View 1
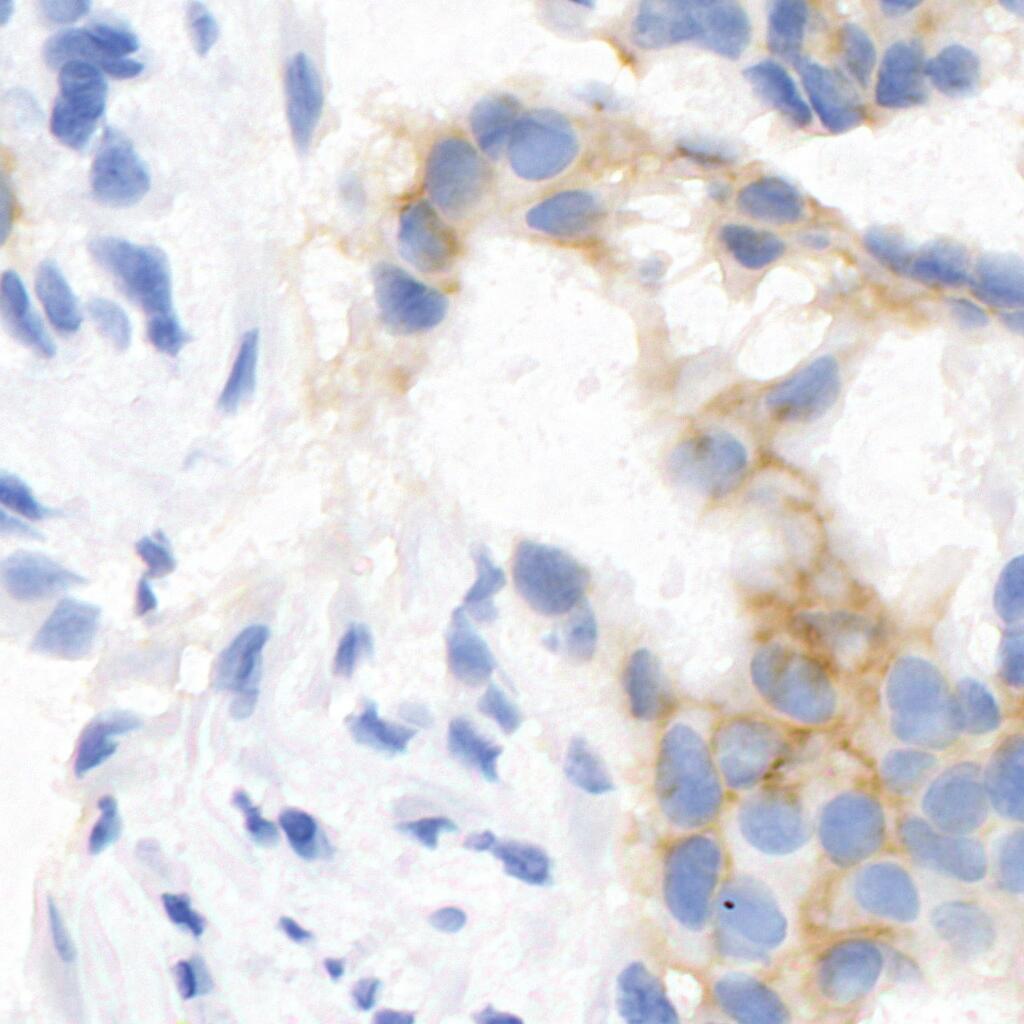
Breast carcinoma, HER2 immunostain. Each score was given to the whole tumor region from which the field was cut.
HER2 score of the region: 1+
Interpretation: negative
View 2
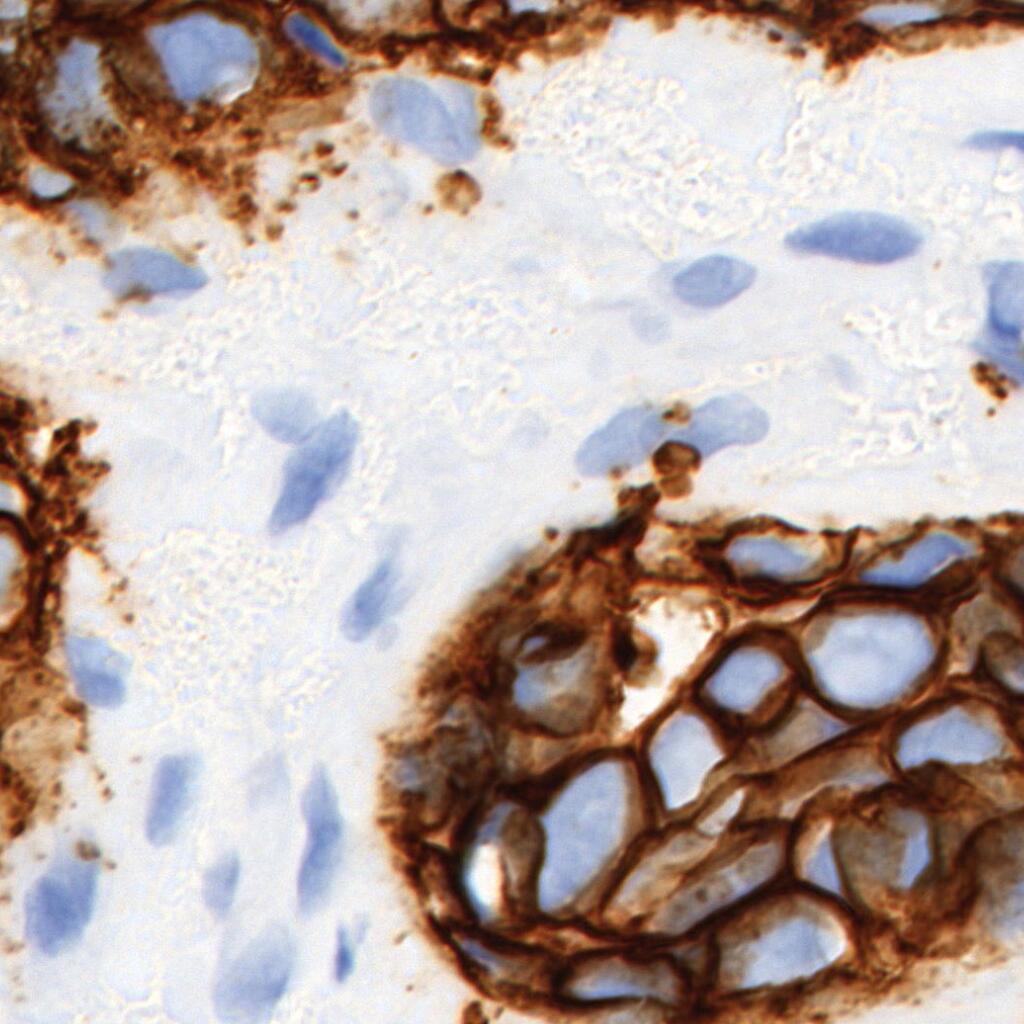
Region's HER2 IHC score: 3+
Interpretation: positive
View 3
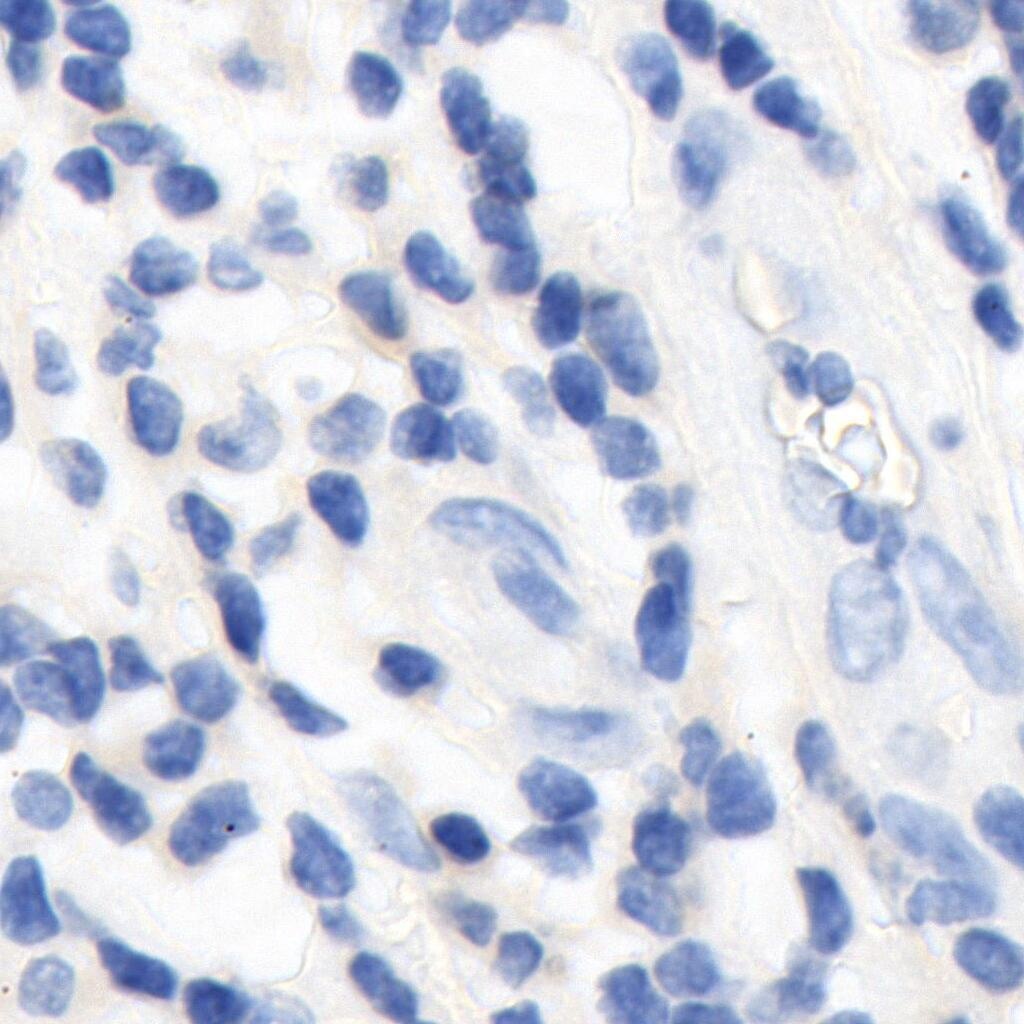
HER2 score of the region: 0
Interpretation: negative
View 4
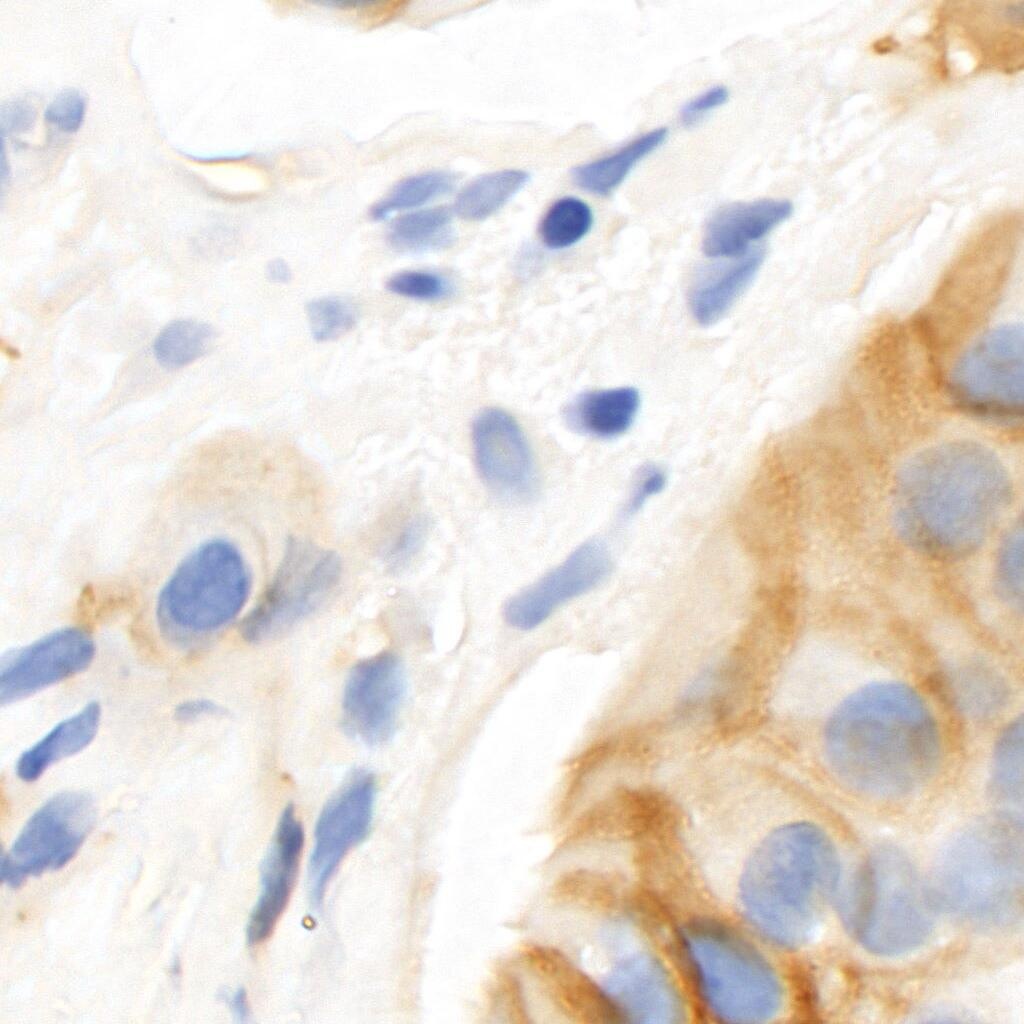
HER2 score of the region: 2+
Interpretation: equivocal